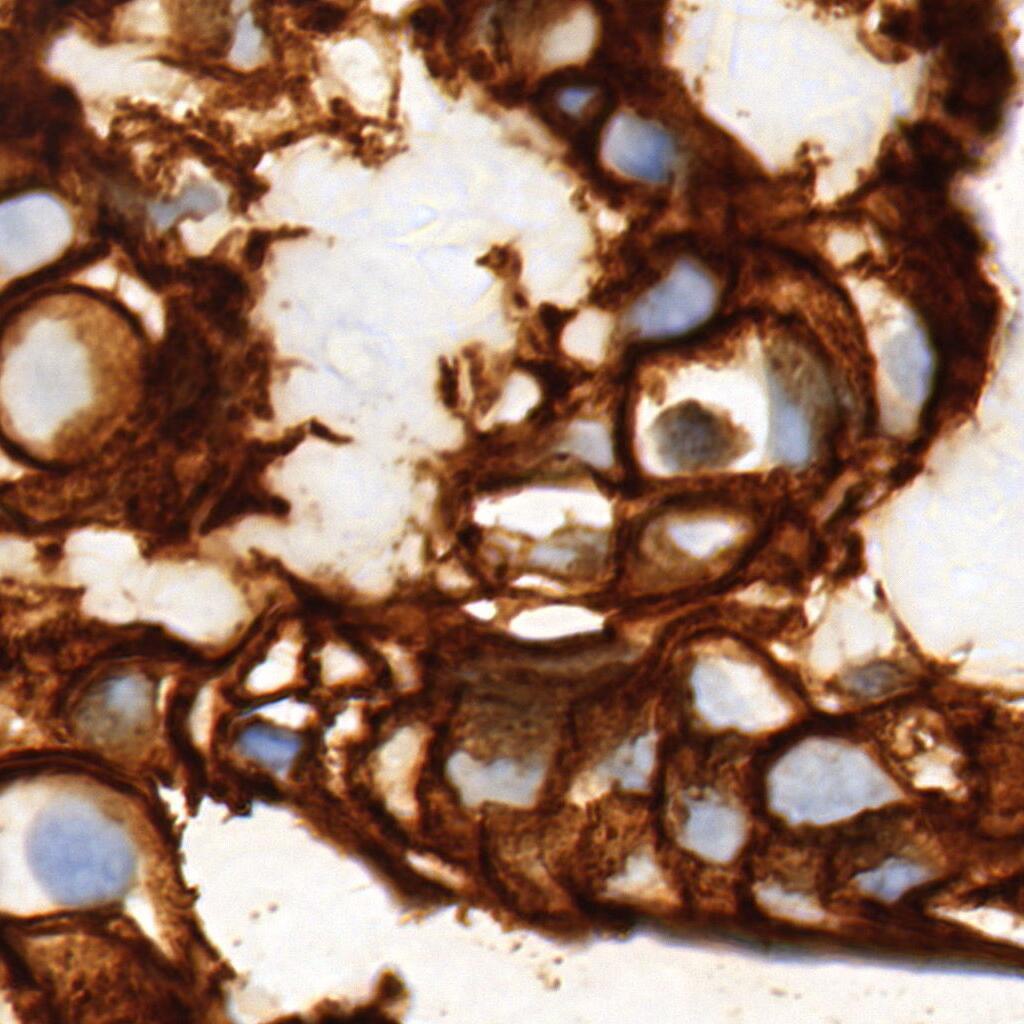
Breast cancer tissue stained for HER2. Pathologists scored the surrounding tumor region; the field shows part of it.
HER2 score of the region: 3+ (positive).